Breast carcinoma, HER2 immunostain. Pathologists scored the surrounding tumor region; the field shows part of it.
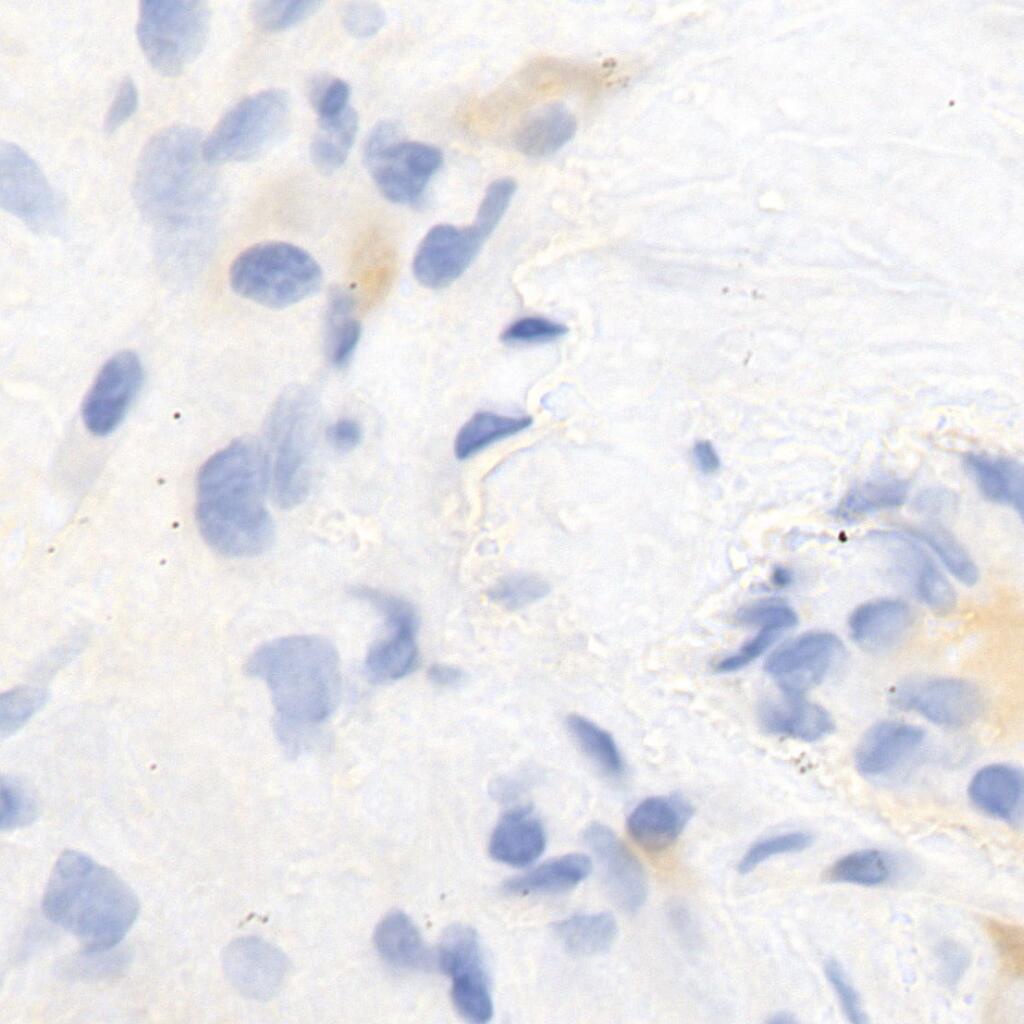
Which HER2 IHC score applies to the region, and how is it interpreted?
The region is negative for HER2 by immunohistochemistry (score 0).